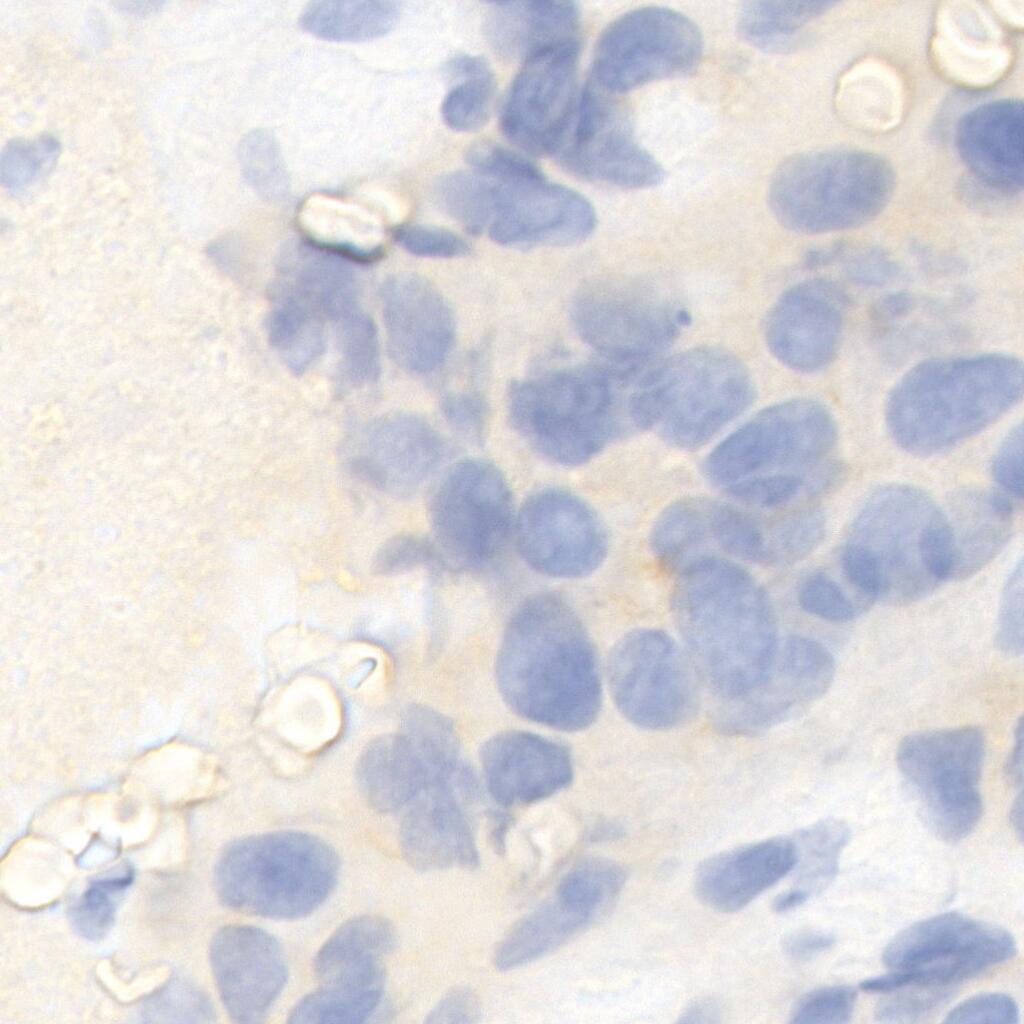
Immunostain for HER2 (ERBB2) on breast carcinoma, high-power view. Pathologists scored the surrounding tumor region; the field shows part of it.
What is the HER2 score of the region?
IHC score of the tumor region: 0 (negative).